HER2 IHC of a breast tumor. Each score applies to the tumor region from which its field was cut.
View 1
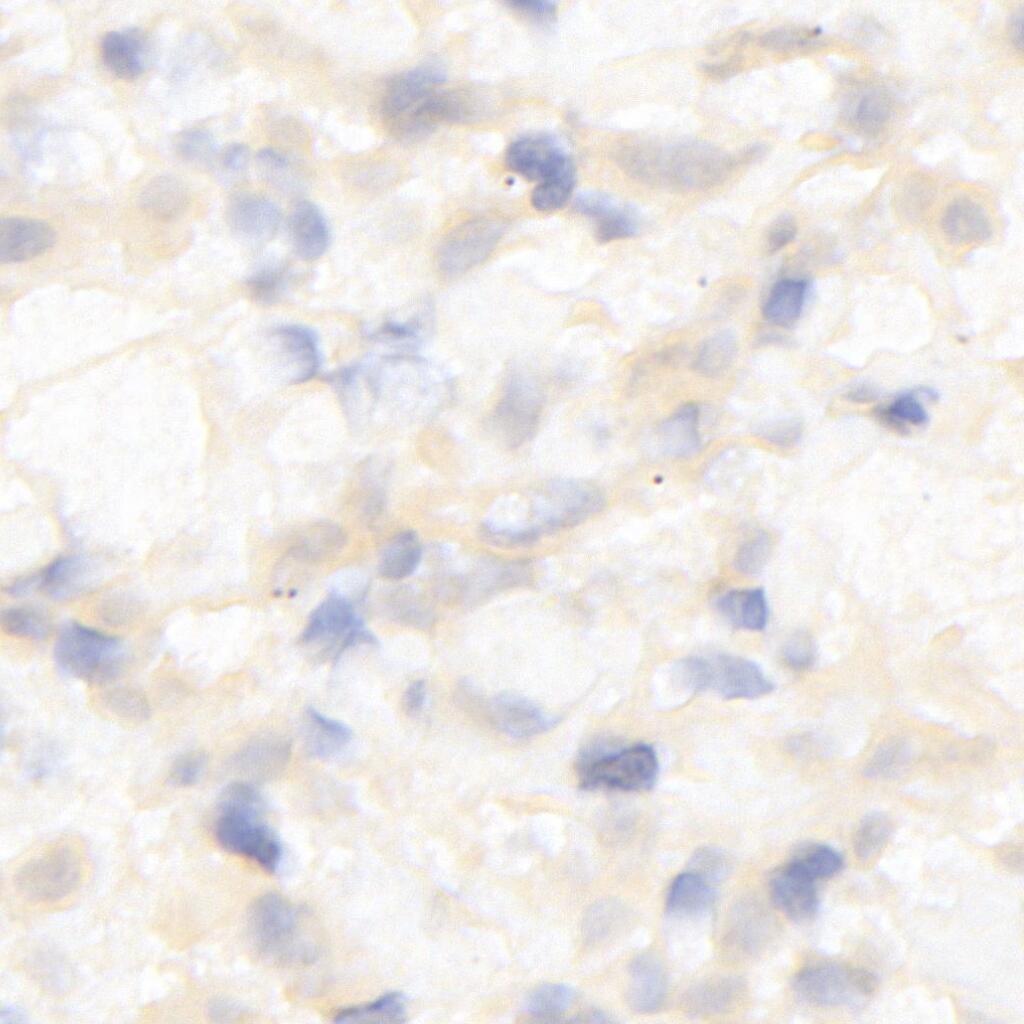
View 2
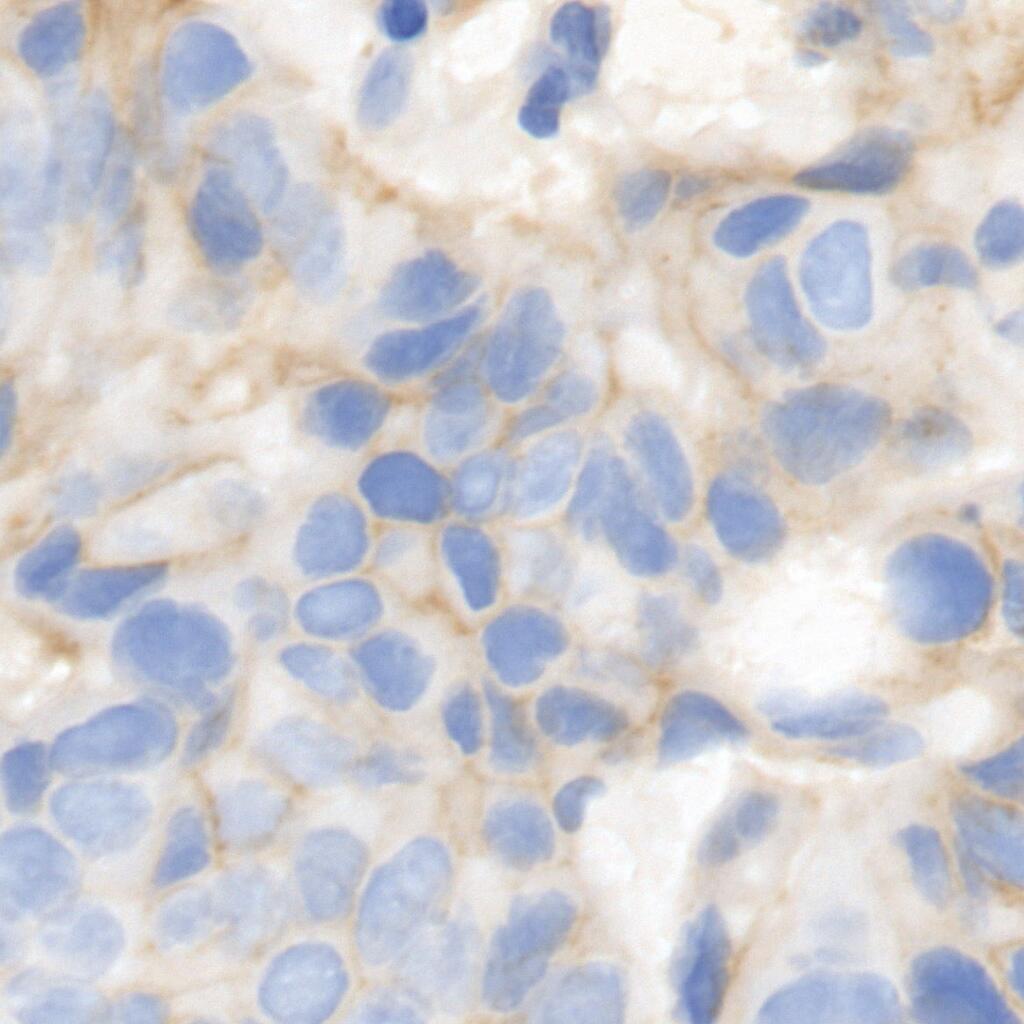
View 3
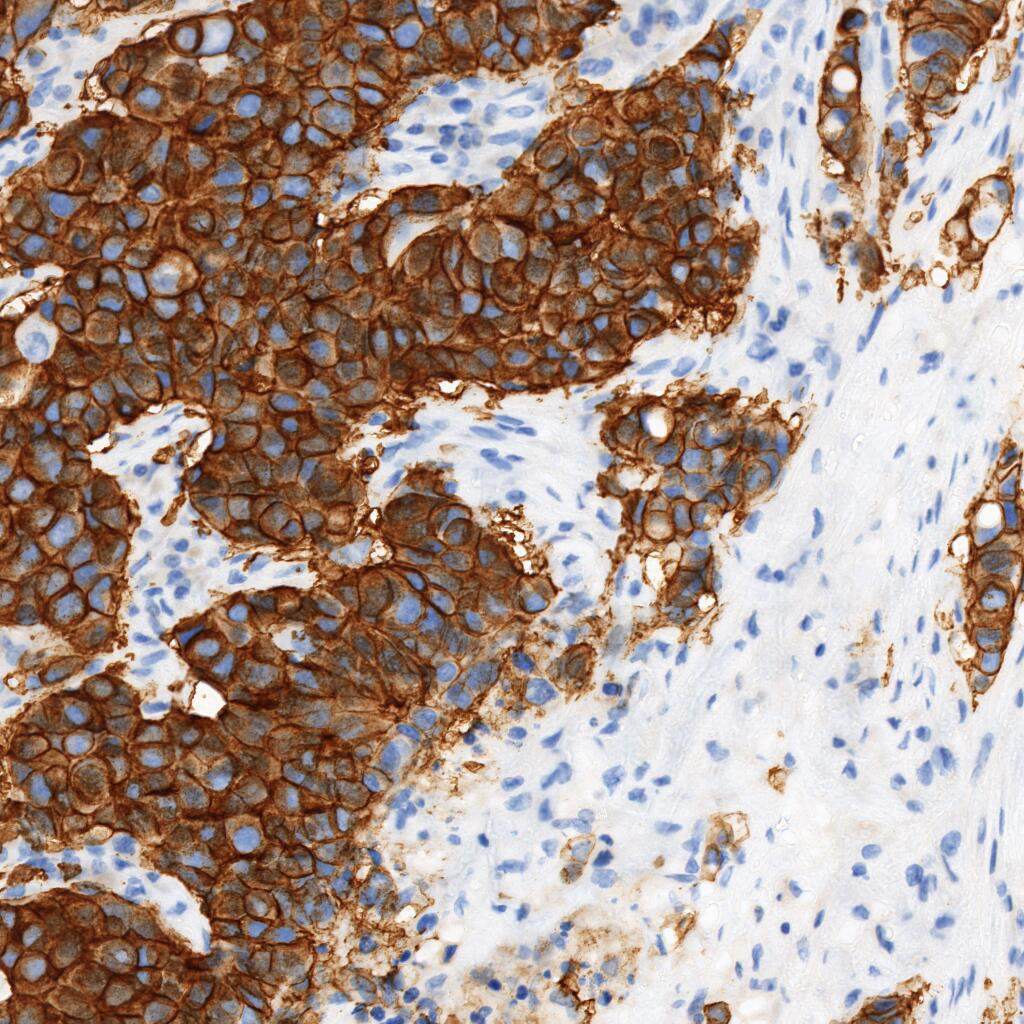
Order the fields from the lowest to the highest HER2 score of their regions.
View 1 (0), View 2 (1+), View 3 (3+).
View 1: negative.
View 2: negative.
View 3: positive.